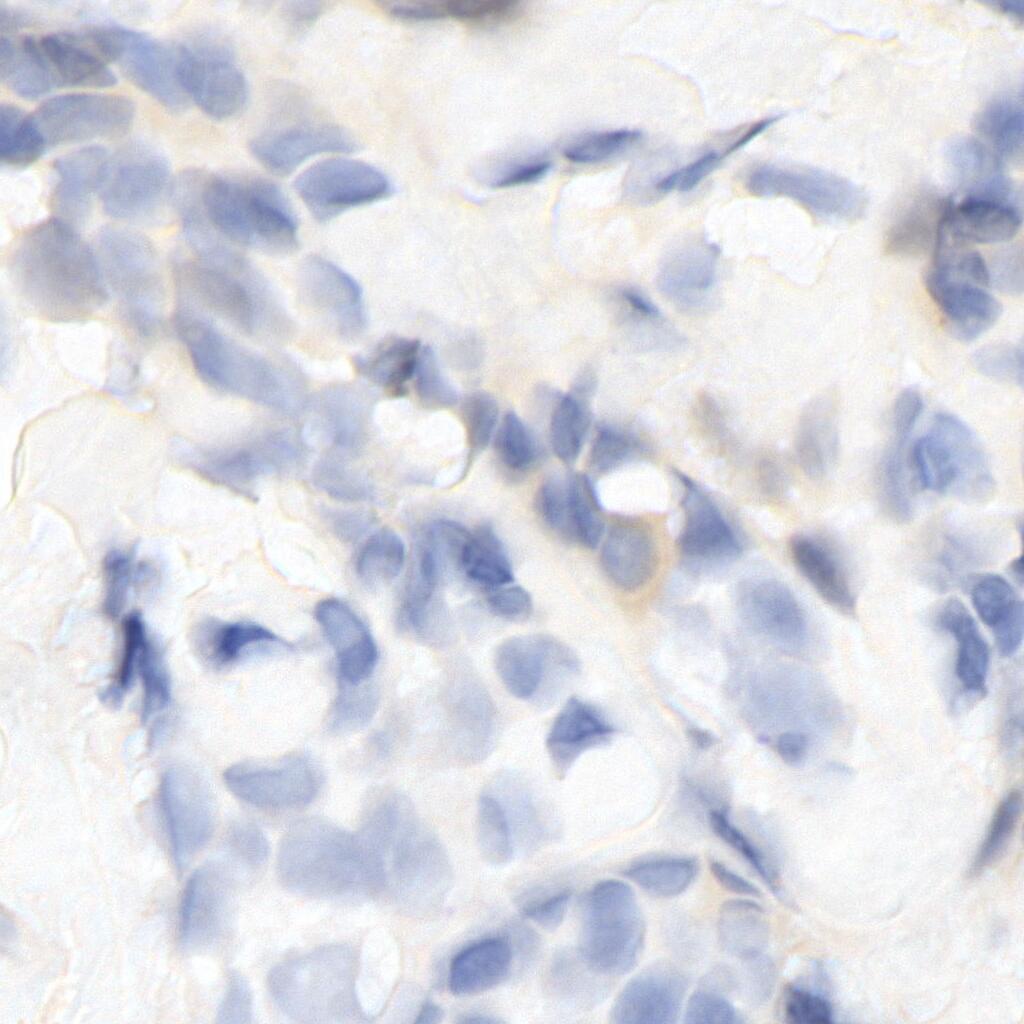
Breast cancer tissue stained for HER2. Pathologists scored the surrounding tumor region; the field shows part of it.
{"region_her2_score": "0", "interpretation": "negative"}